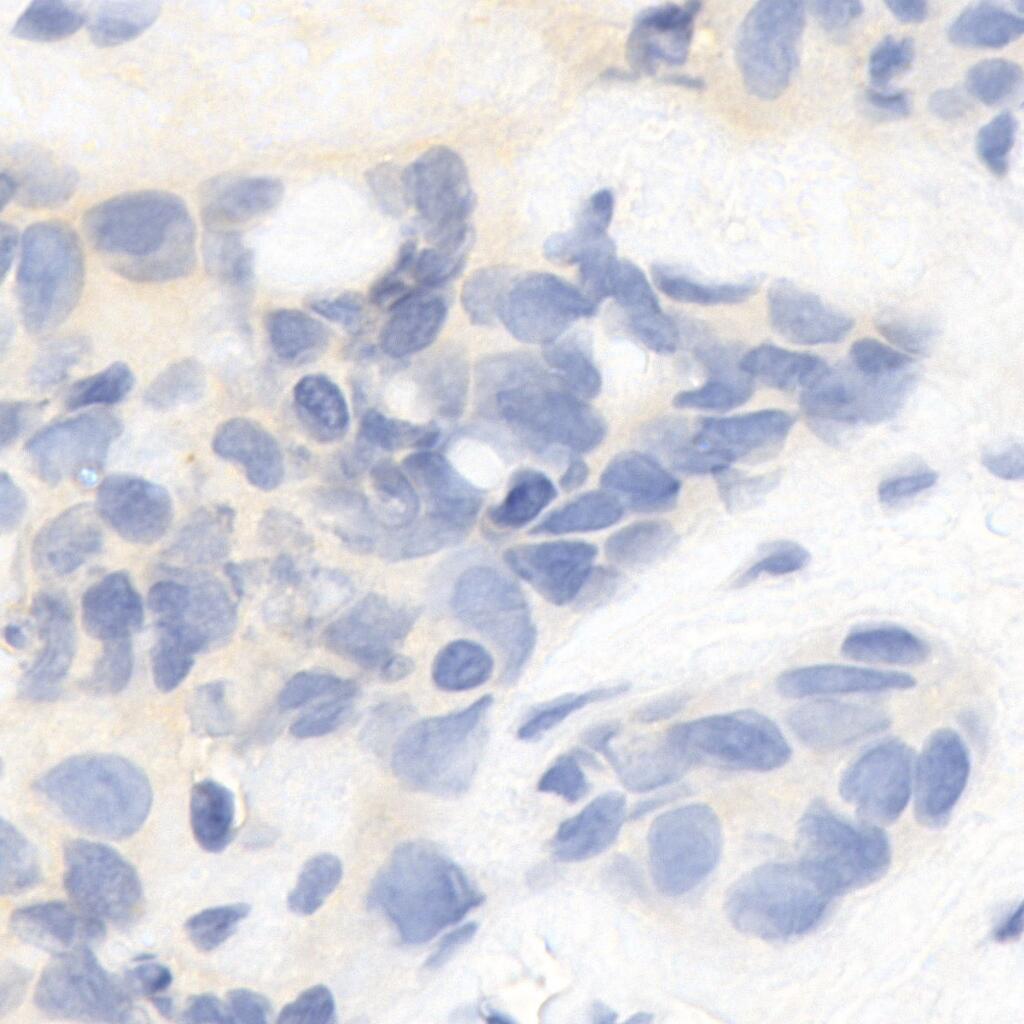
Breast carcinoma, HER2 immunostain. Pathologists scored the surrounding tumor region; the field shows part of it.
HER2 score of the region: 0
Interpretation: negative